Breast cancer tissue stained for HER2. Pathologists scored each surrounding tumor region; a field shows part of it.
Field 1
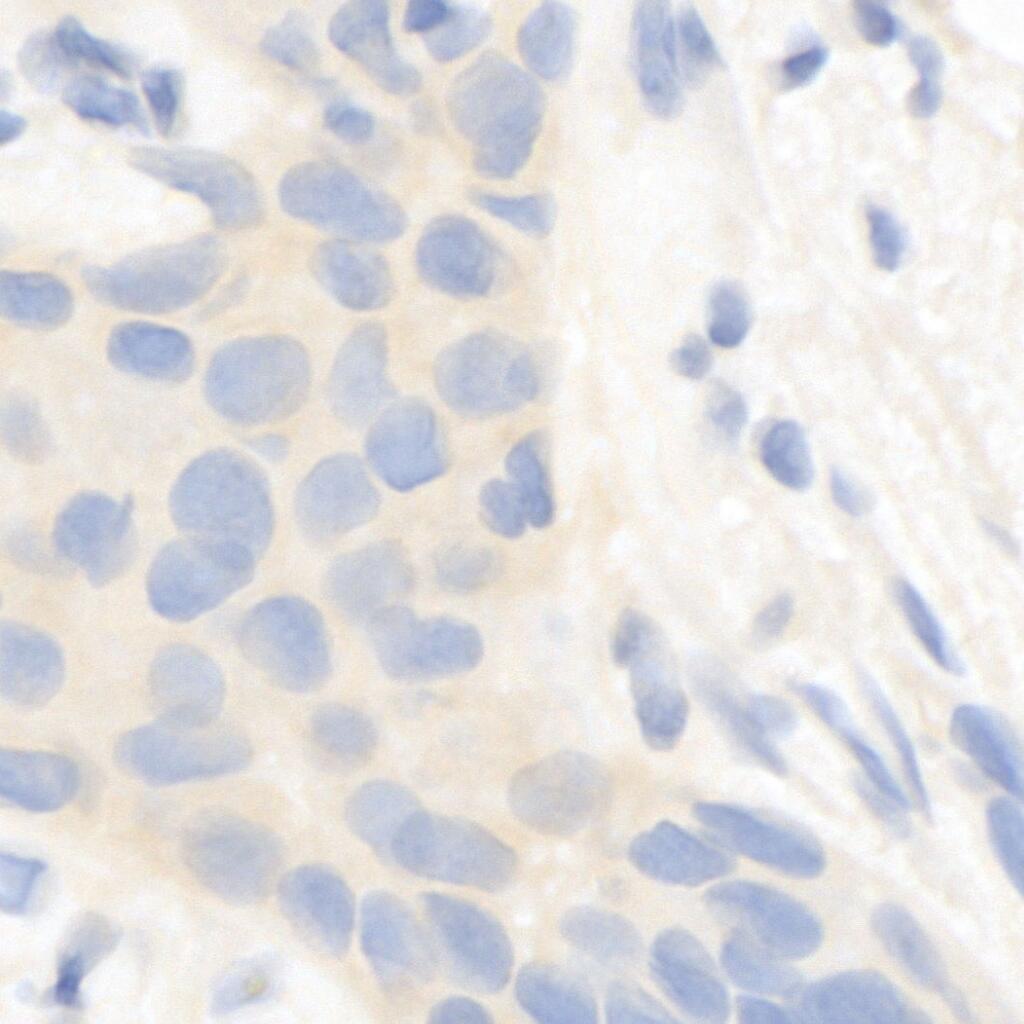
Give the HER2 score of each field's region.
The region is negative for HER2 by immunohistochemistry (score 0).
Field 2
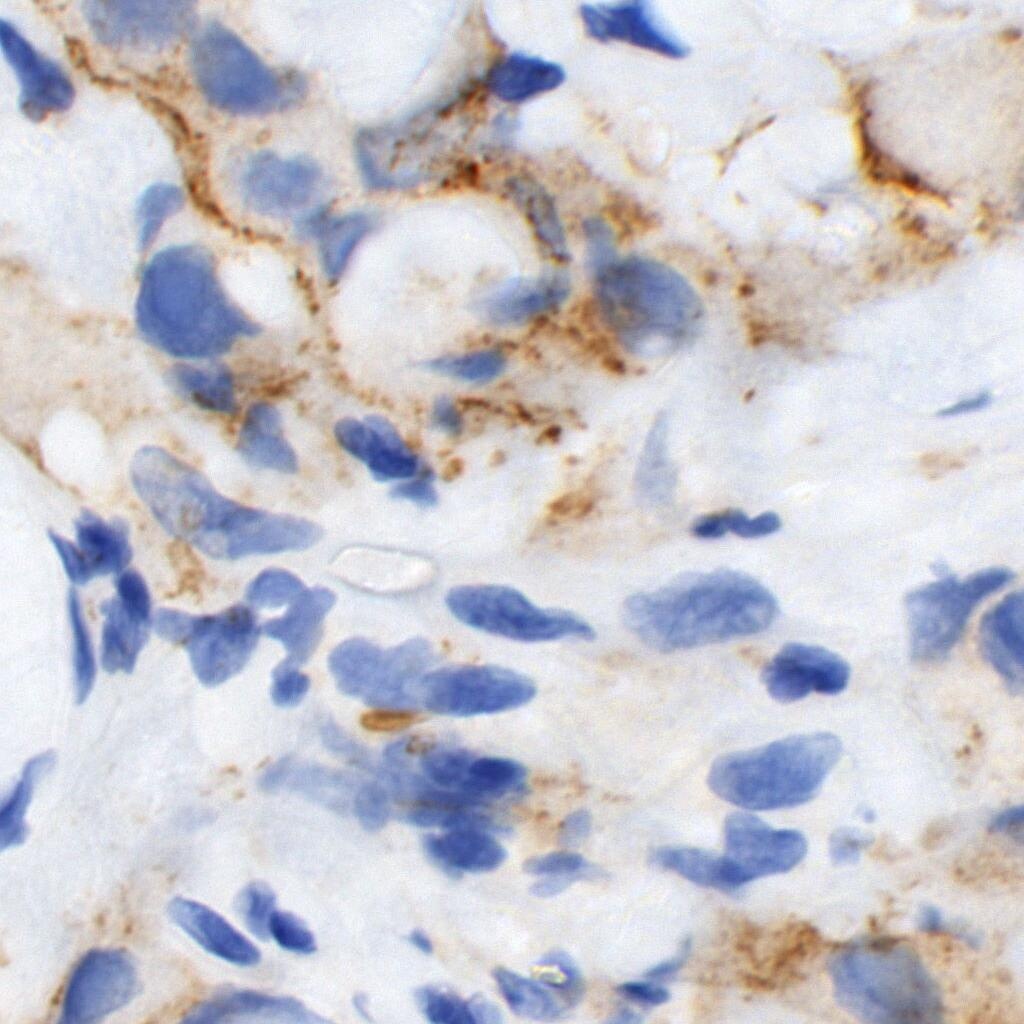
The region is equivocal for HER2 by immunohistochemistry (score 2+).